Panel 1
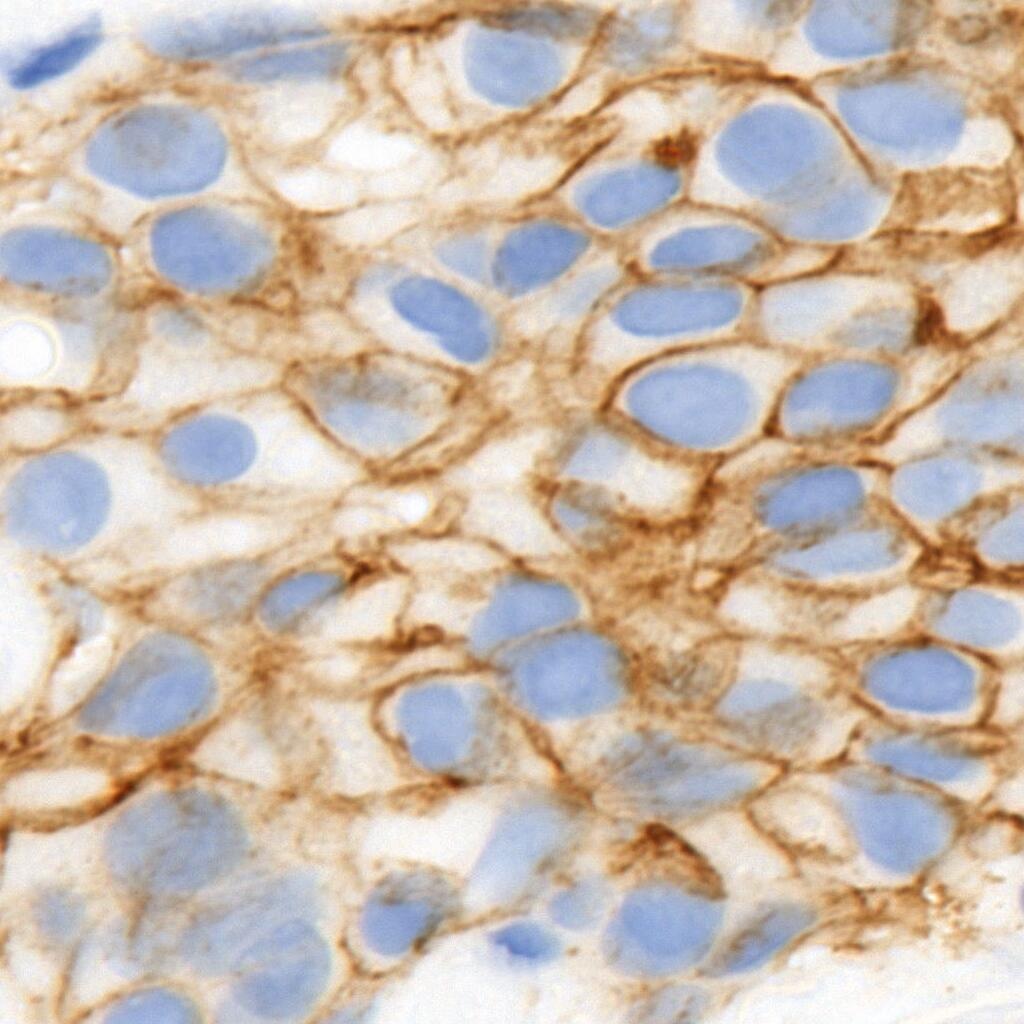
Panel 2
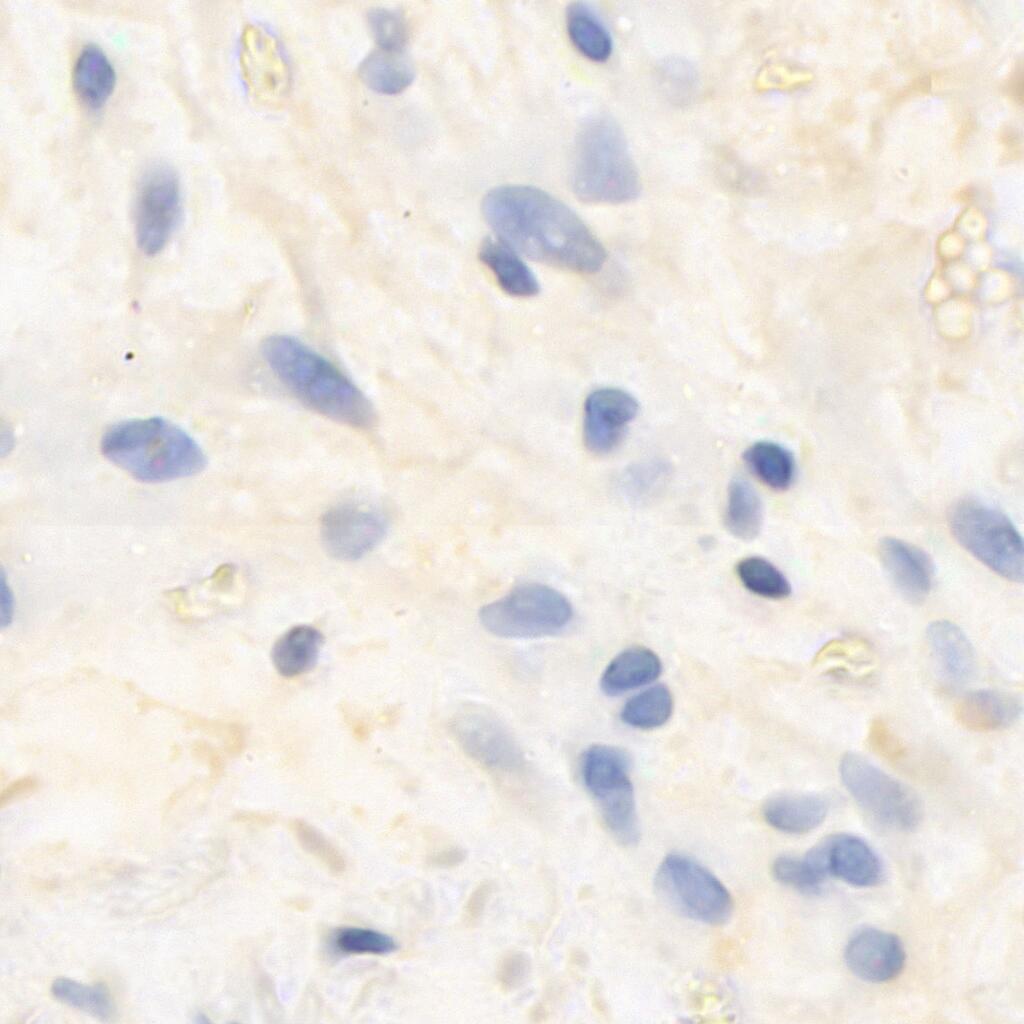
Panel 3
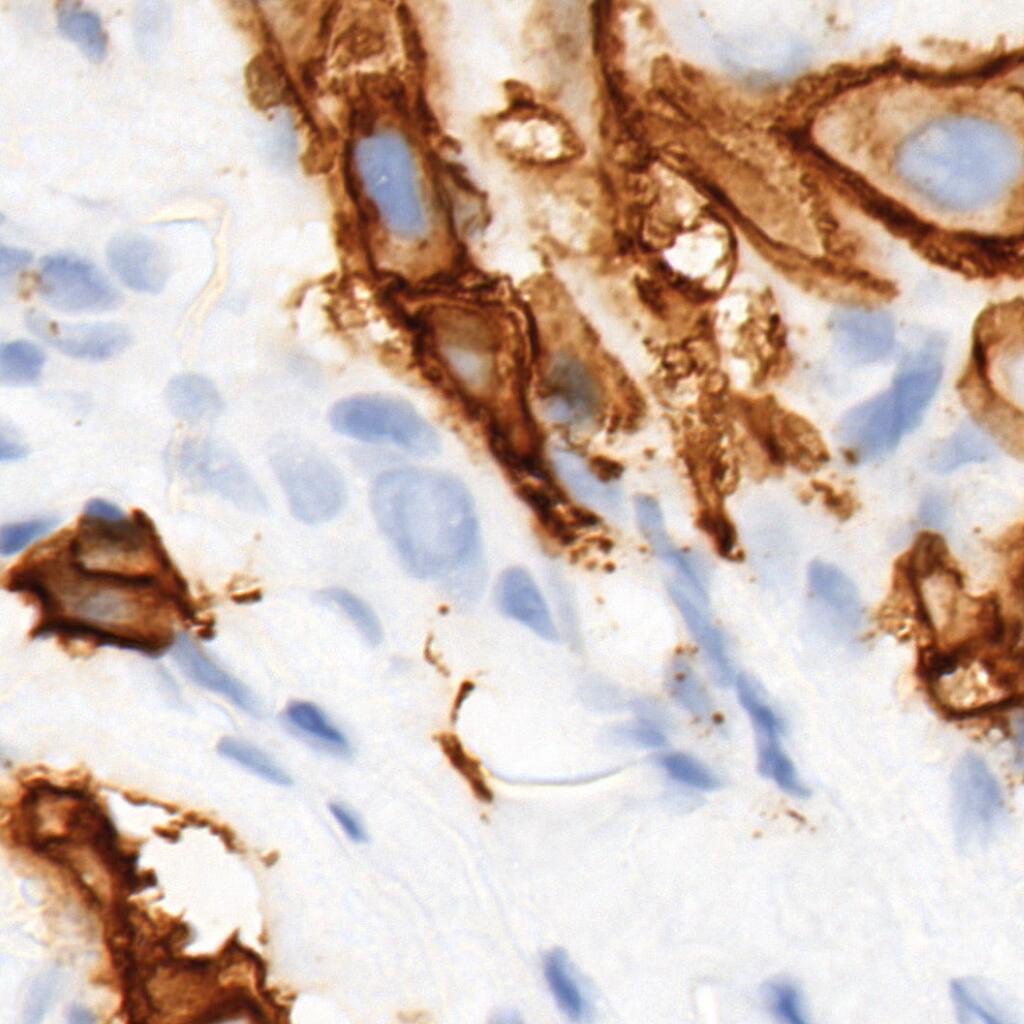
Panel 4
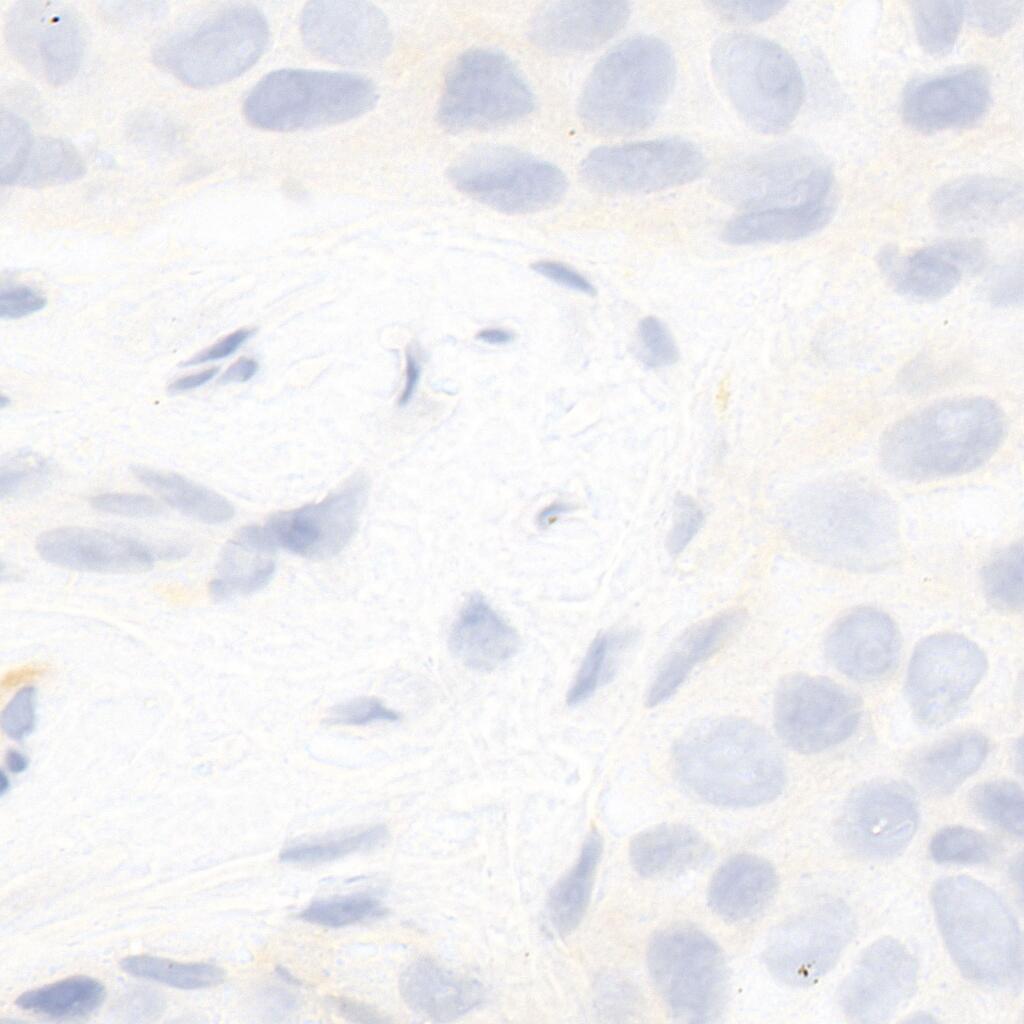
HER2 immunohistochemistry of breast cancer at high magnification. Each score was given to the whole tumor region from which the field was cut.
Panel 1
{"region_her2_score": "2+", "interpretation": "equivocal"}
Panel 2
{"region_her2_ihc_score": "1+", "interpretation": "negative"}
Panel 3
{"region_her2_score": "3+", "interpretation": "positive"}
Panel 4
{"region_her2_score": "0", "interpretation": "negative"}